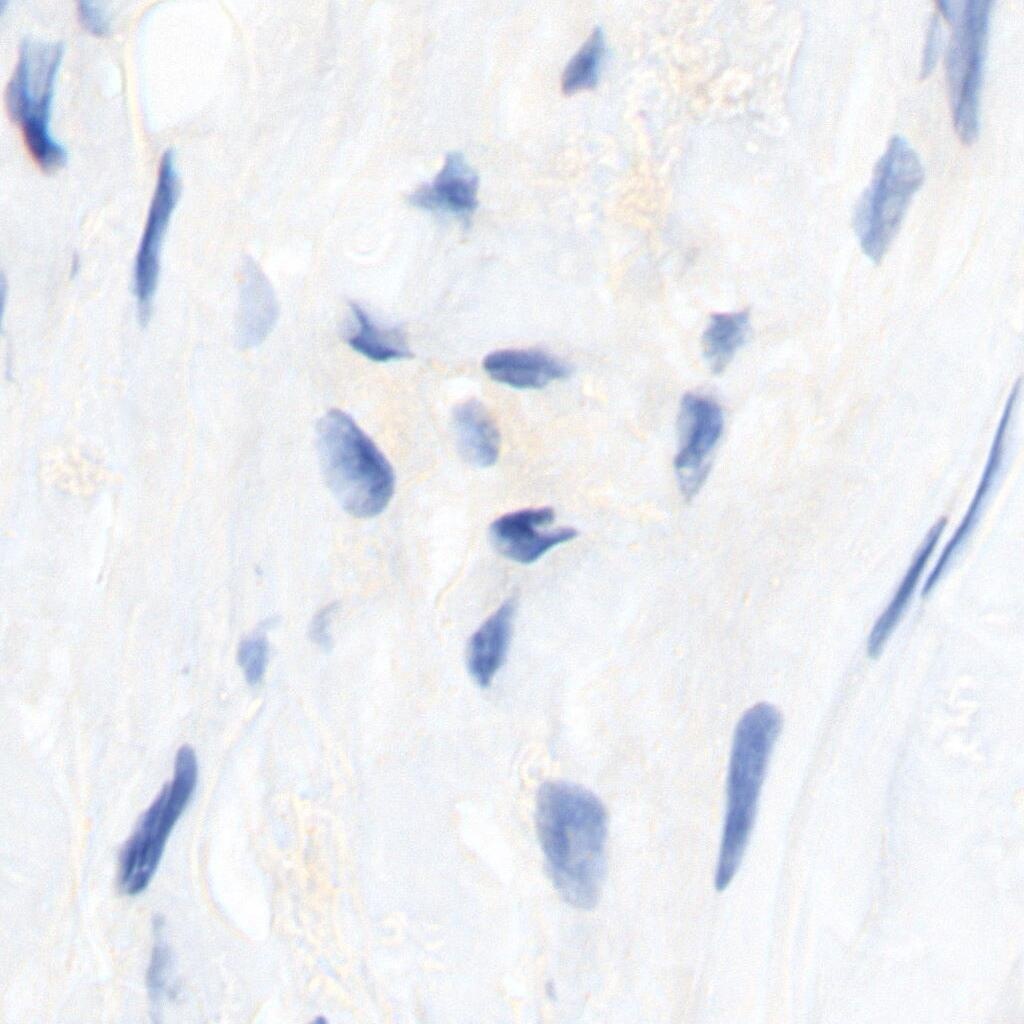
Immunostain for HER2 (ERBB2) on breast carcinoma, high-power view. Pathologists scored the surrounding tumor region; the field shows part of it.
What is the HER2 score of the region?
IHC score of the tumor region: 0, negative.